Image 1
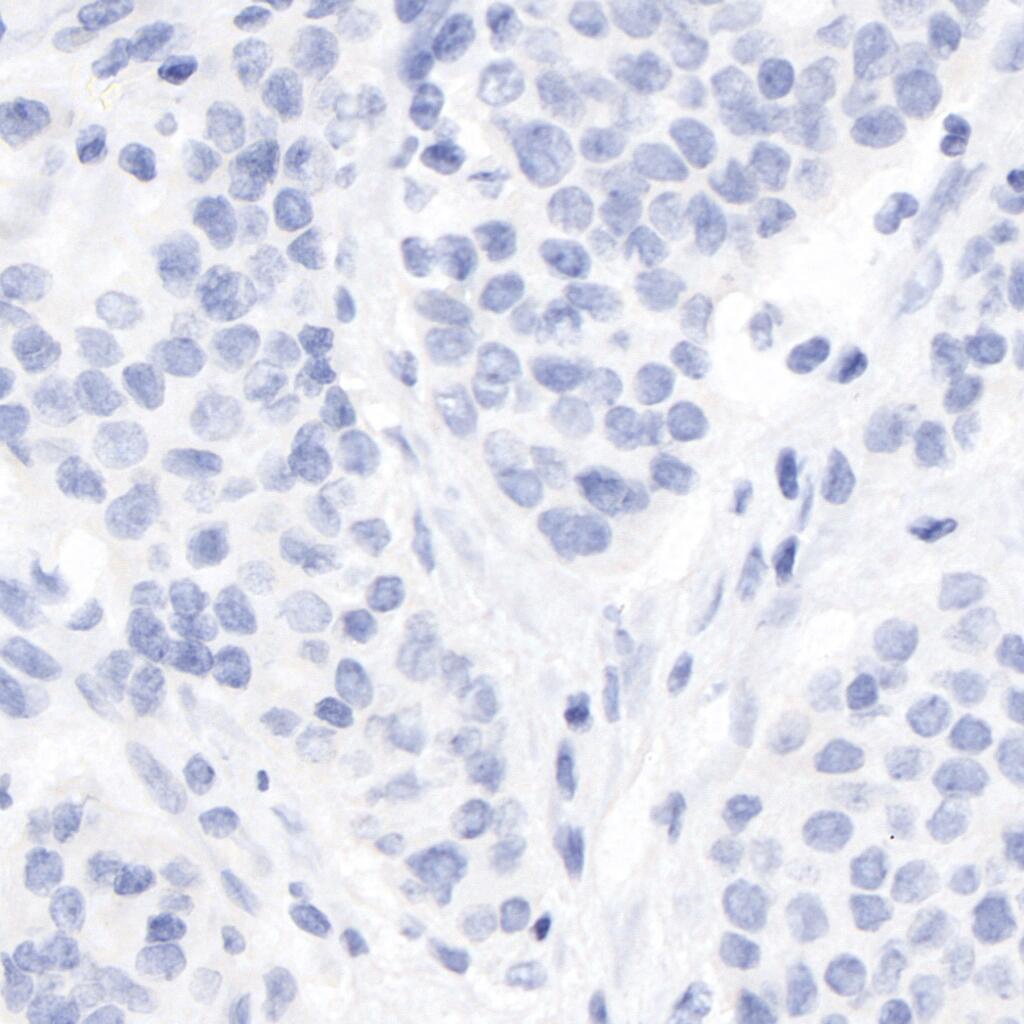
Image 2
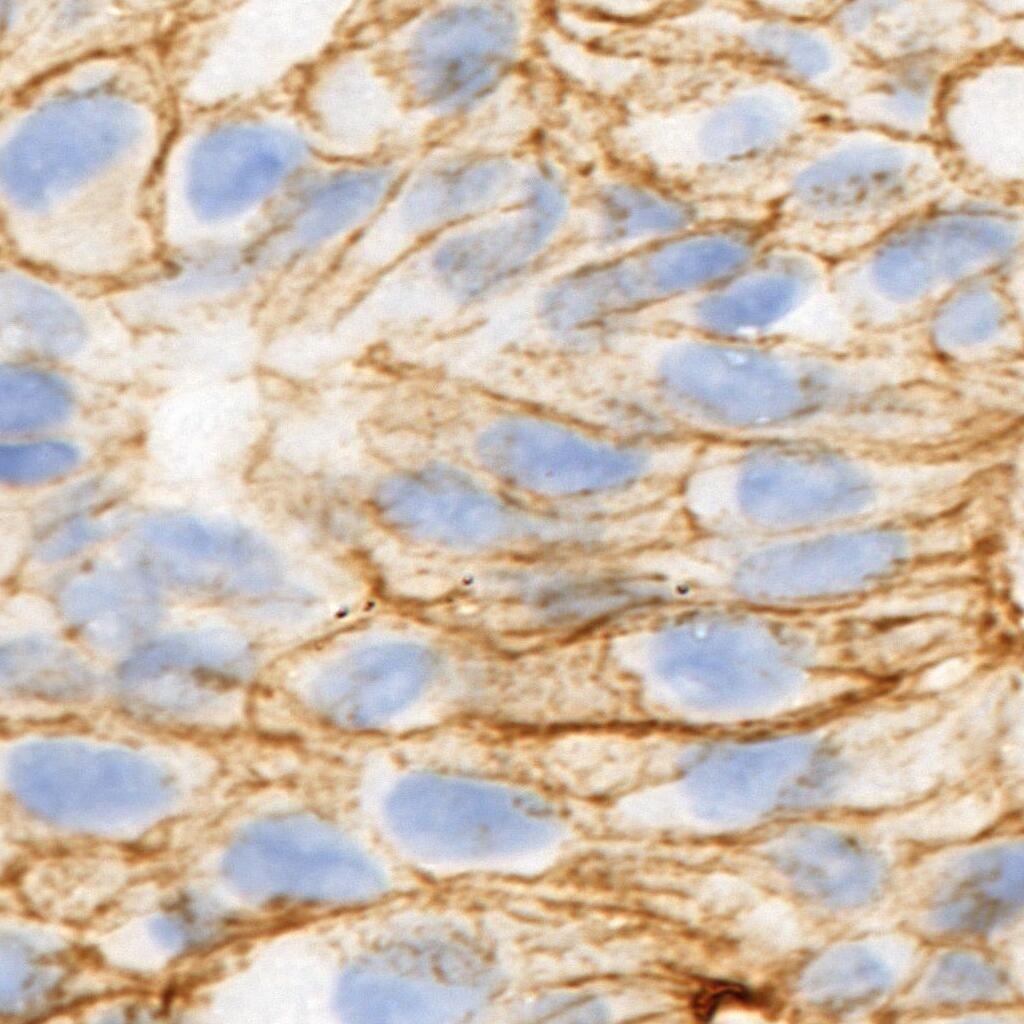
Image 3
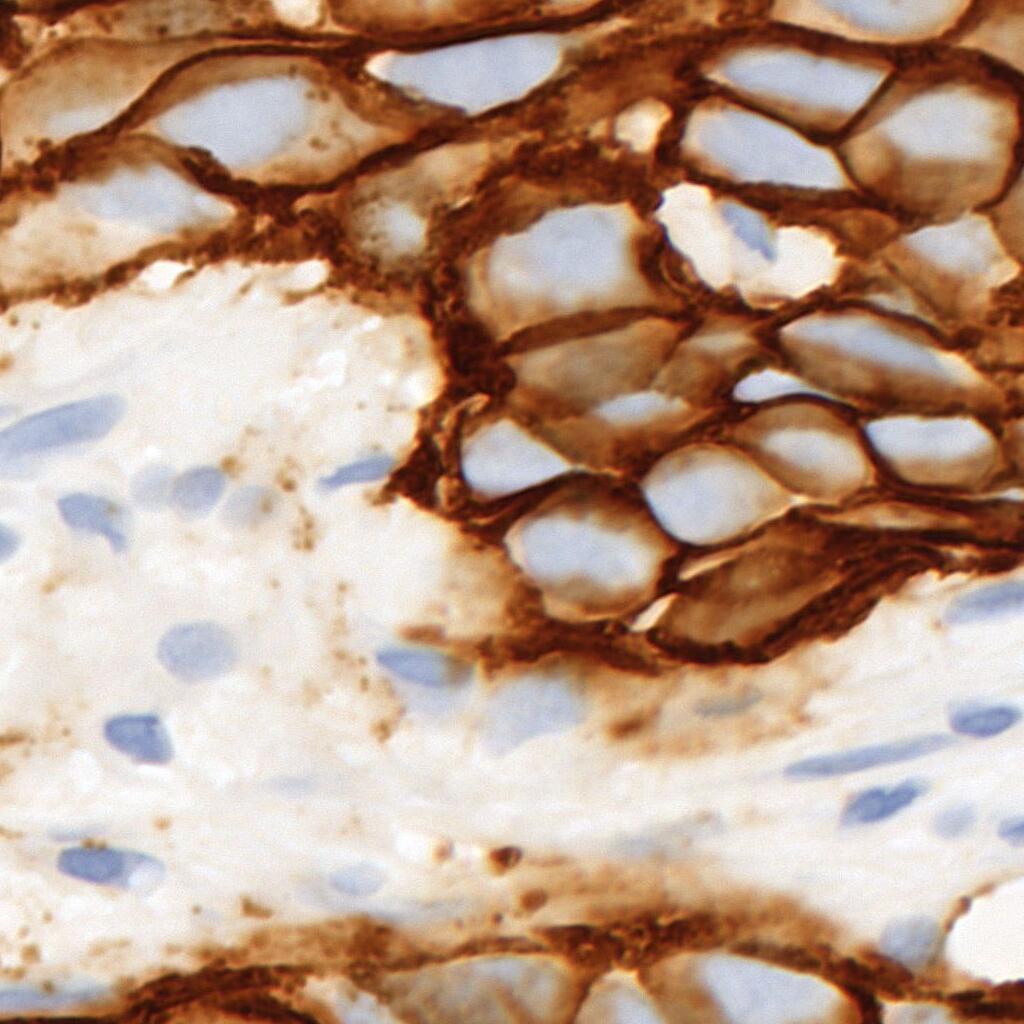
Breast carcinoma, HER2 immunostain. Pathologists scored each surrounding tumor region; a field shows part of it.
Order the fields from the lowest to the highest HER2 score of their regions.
Image 1 (0), Image 2 (2+), Image 3 (3+).
Image 1: negative.
Image 2: equivocal.
Image 3: positive.